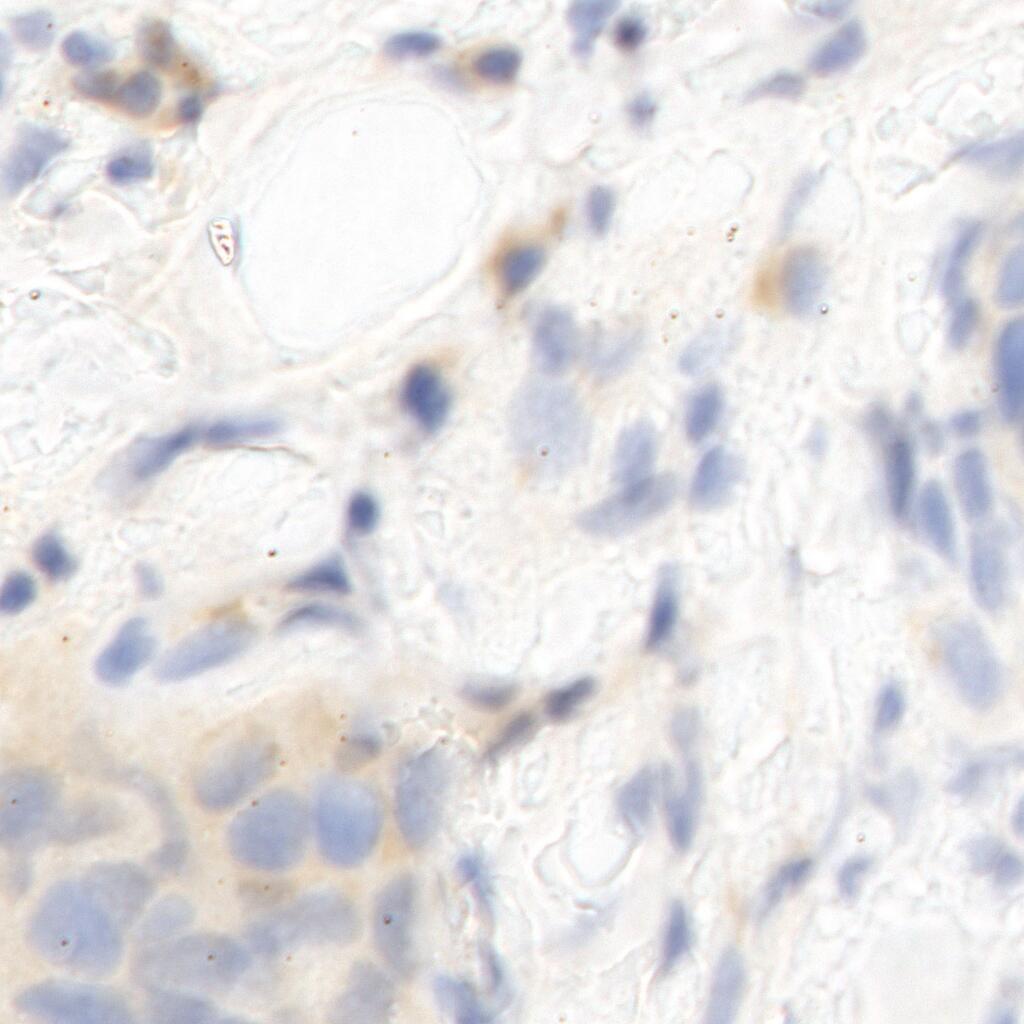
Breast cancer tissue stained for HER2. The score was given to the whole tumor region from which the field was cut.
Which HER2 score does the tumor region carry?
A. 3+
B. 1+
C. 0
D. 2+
C. 0